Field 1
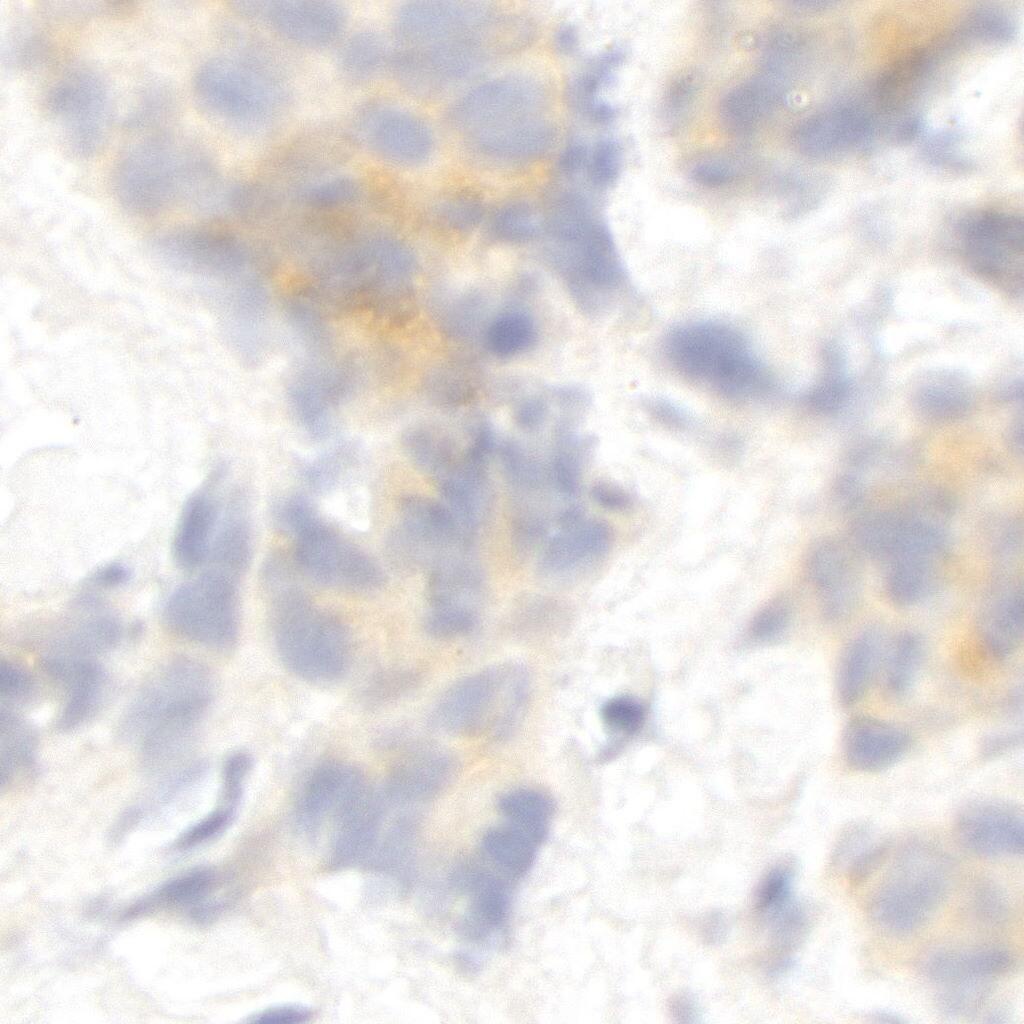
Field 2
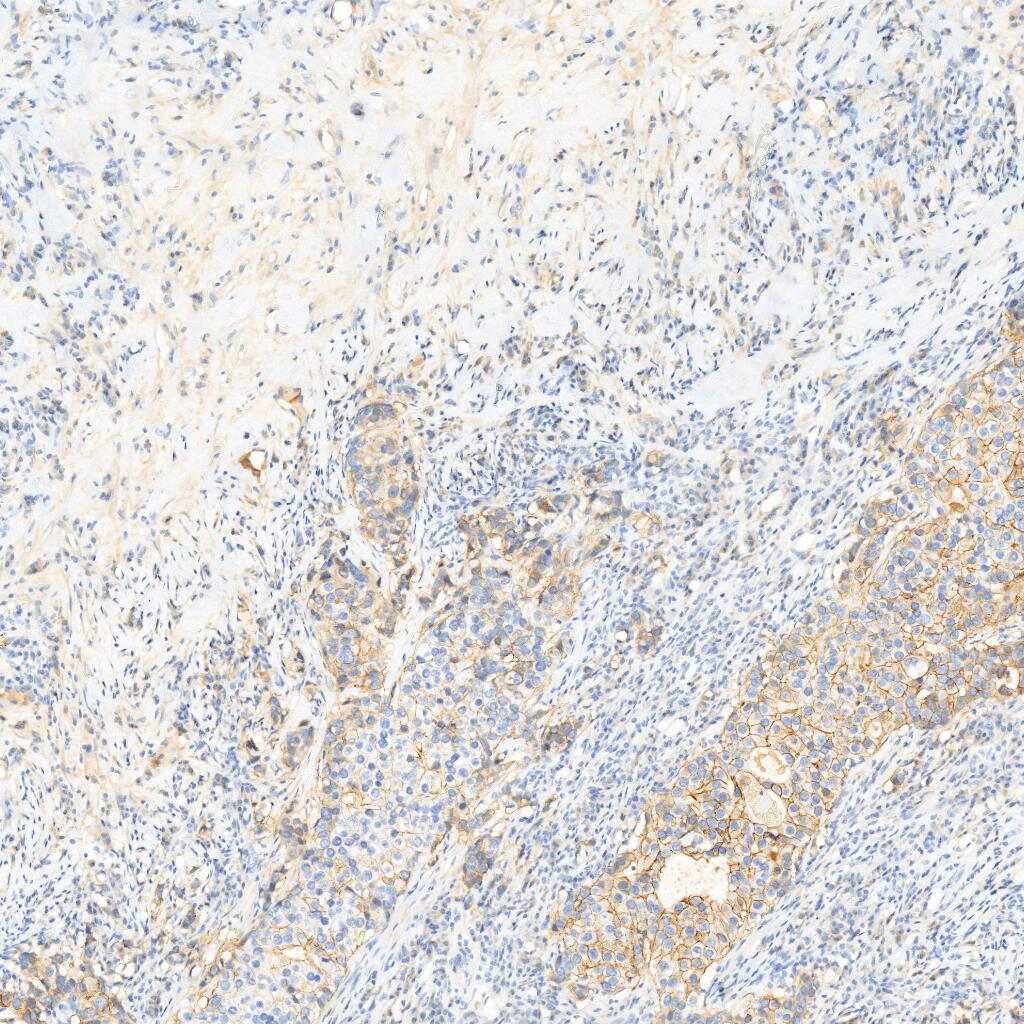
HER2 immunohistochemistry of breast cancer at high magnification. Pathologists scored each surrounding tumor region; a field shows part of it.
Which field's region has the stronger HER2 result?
The region of Field 2 (2+) scores higher than the region of Field 1 (0).
Field 1: negative.
Field 2: equivocal.